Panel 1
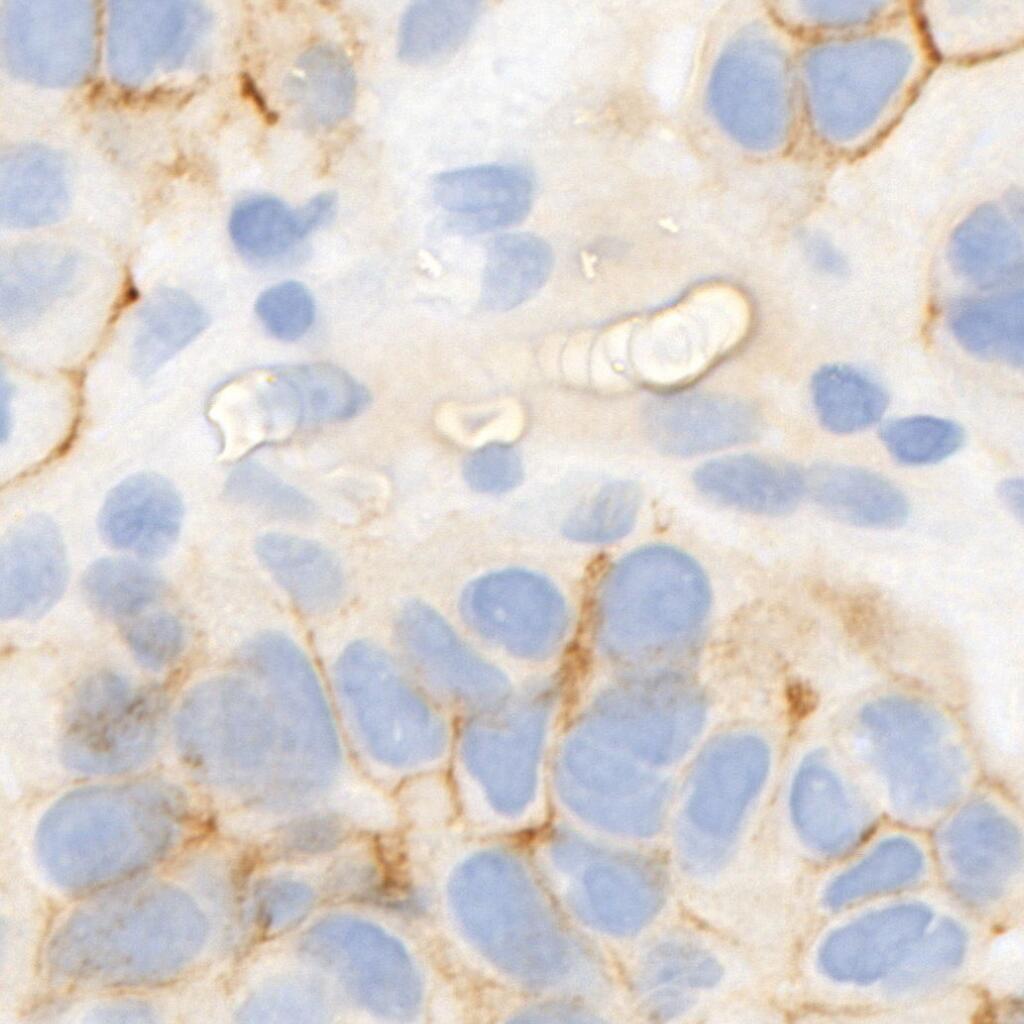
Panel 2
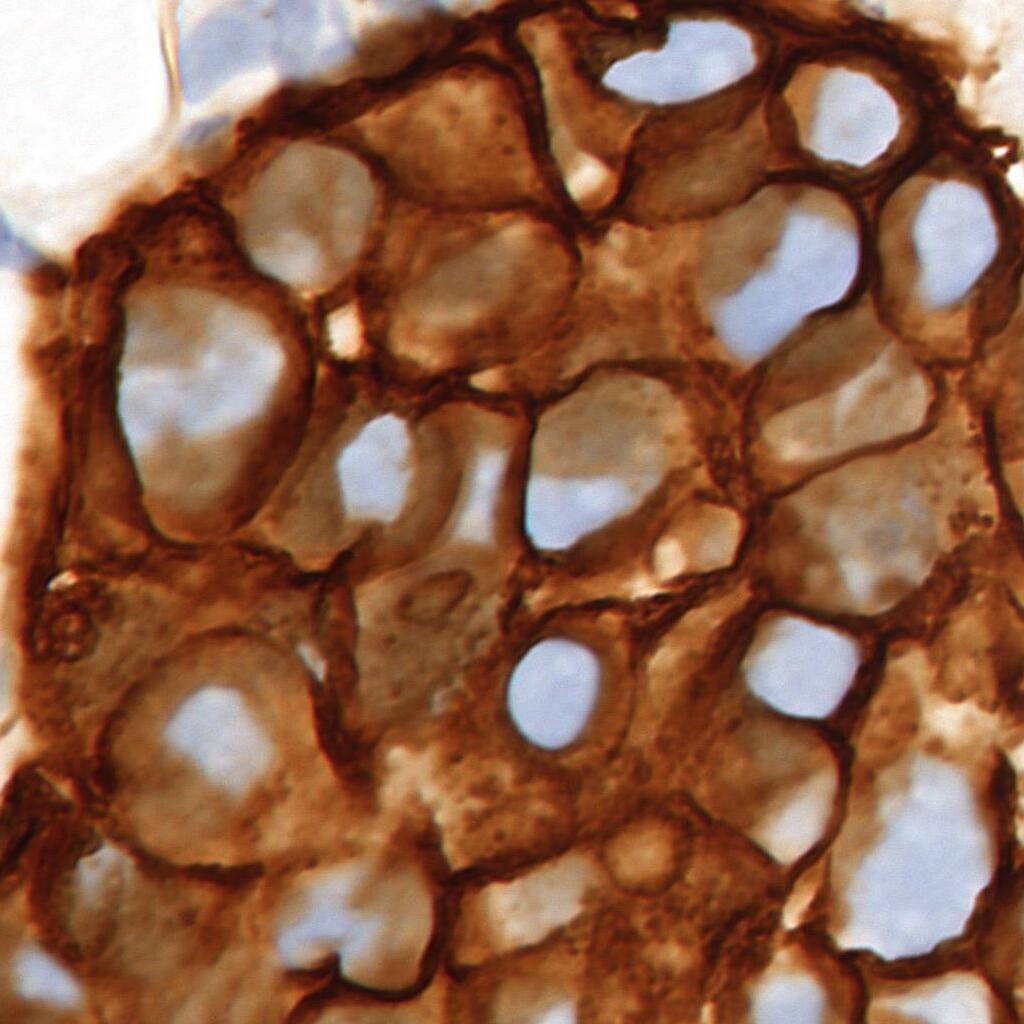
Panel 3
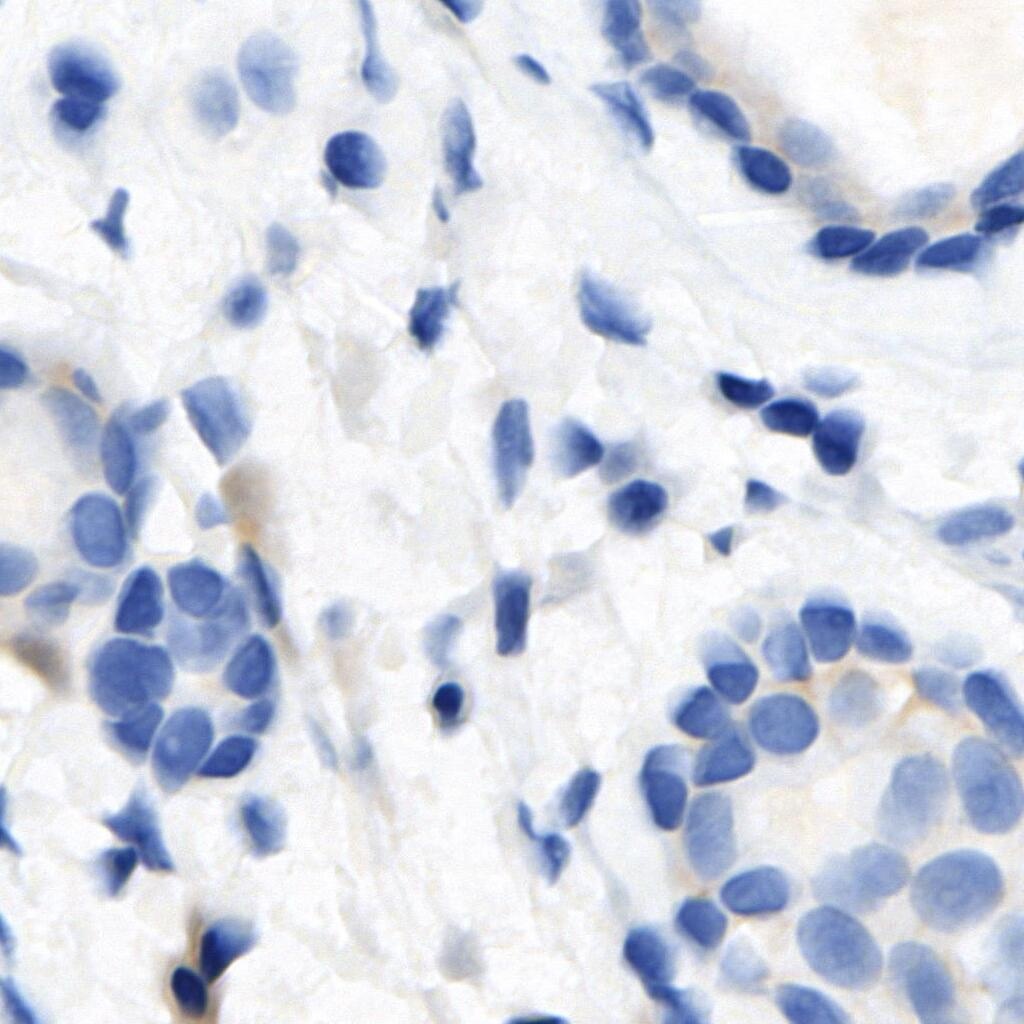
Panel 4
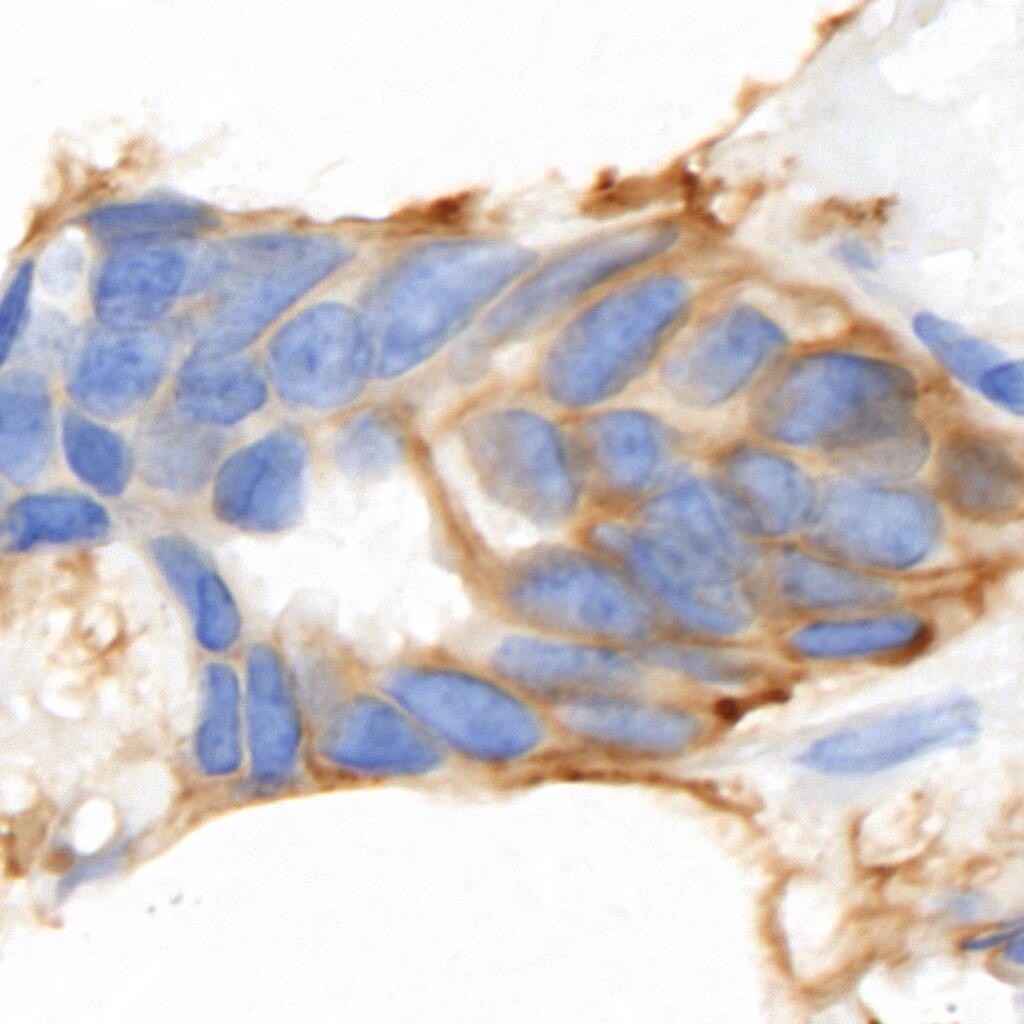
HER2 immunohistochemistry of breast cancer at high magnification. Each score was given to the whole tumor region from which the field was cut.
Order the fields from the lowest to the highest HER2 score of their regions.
Panel 3 (0), Panel 1 (1+), Panel 4 (2+), Panel 2 (3+).
Panel 1: negative.
Panel 2: positive.
Panel 3: negative.
Panel 4: equivocal.